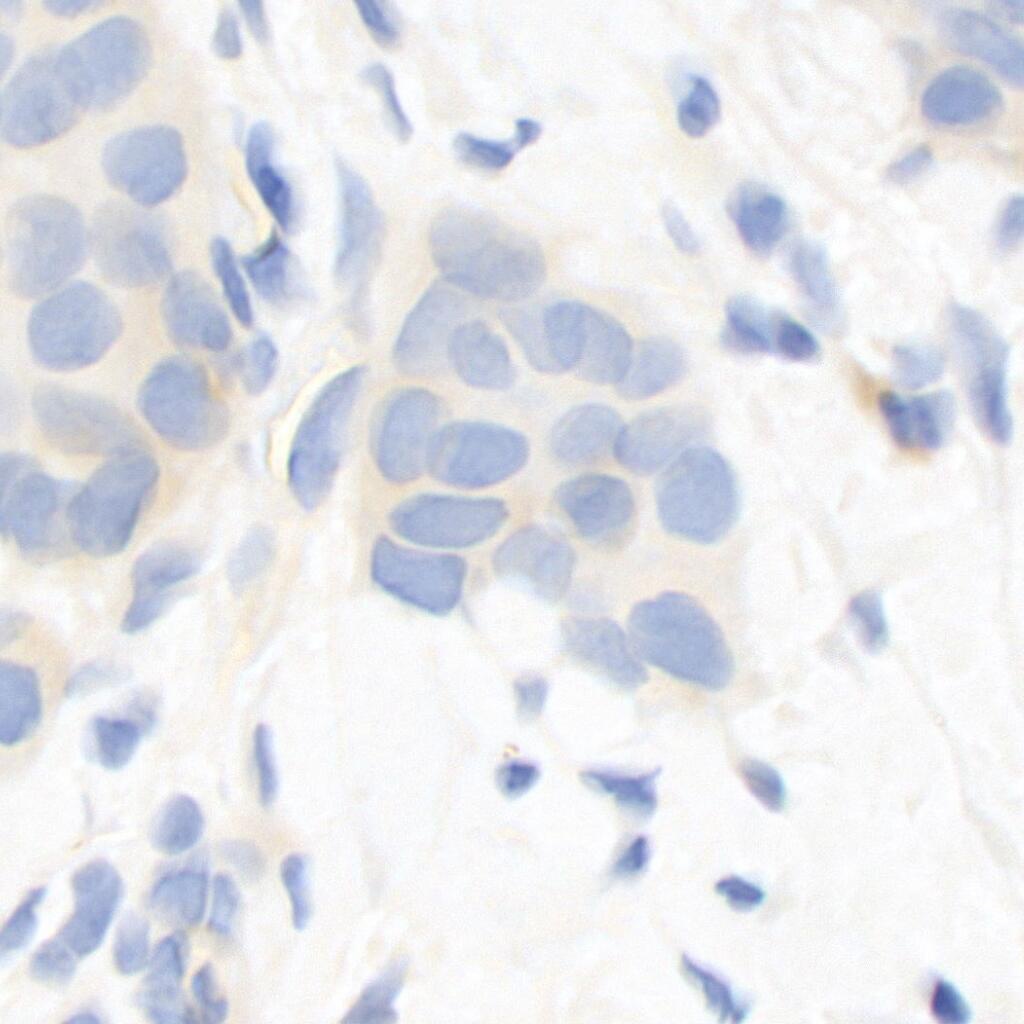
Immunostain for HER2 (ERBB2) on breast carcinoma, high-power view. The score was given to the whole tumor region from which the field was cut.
IHC score of the tumor region: 0
Interpretation: negative